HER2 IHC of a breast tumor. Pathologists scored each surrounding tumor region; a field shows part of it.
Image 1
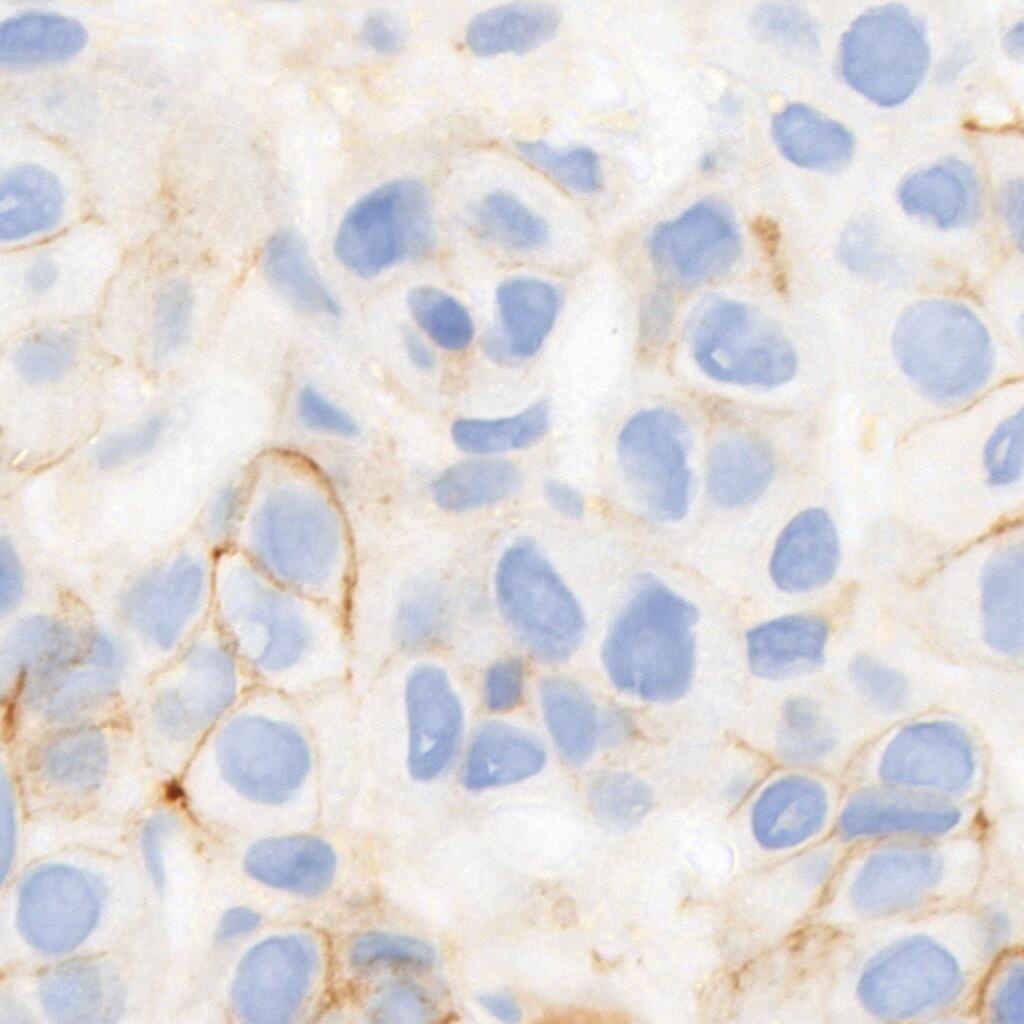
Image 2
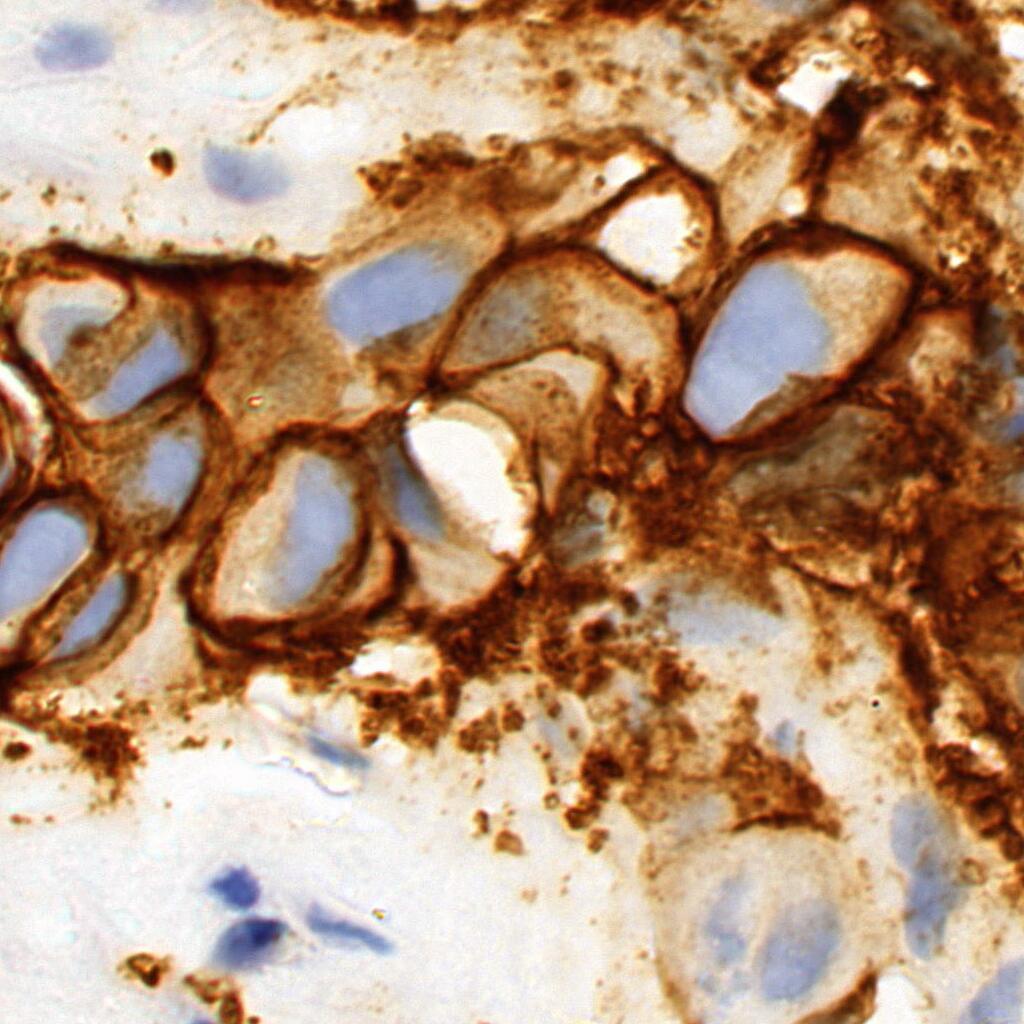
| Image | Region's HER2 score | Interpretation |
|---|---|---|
| 1 | 1+ | negative |
| 2 | 3+ | positive |